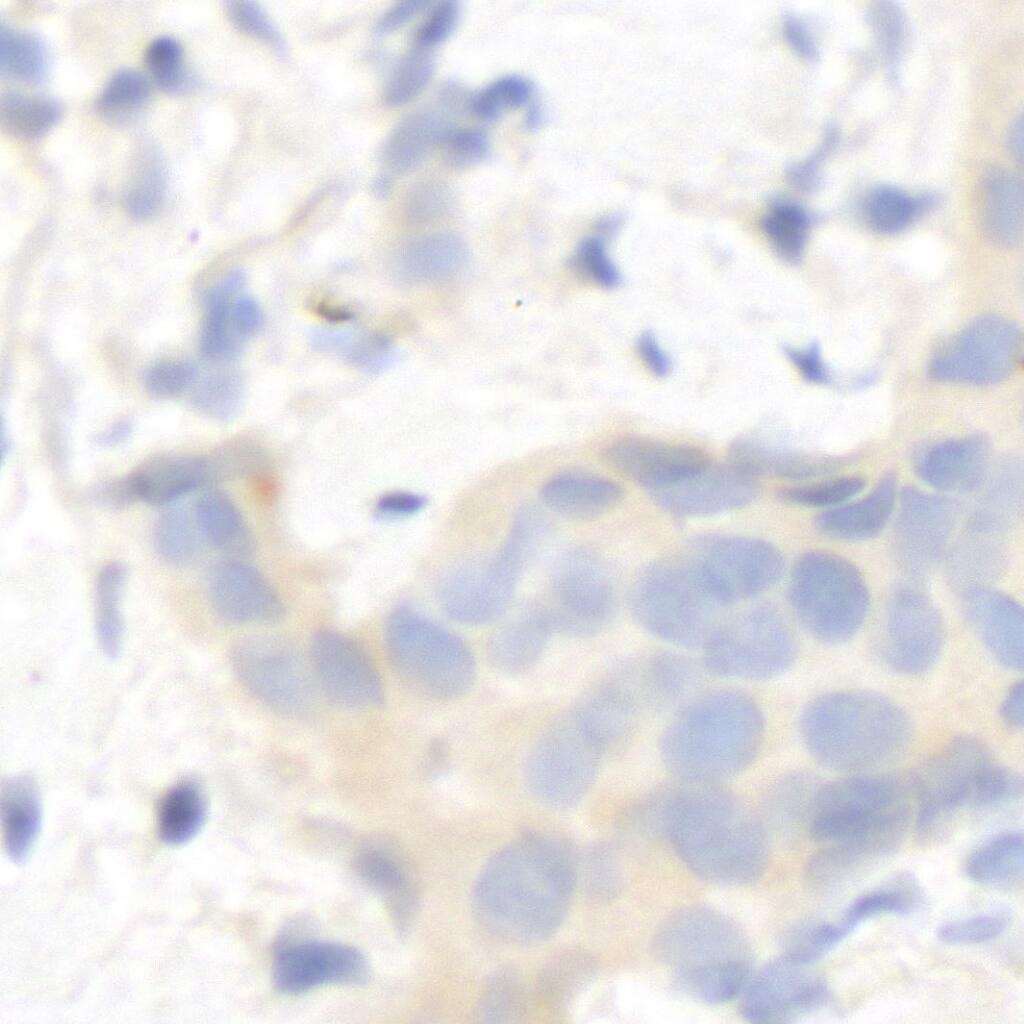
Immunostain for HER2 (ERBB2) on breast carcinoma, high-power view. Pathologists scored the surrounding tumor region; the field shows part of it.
The region is negative for HER2 by immunohistochemistry (score 0).